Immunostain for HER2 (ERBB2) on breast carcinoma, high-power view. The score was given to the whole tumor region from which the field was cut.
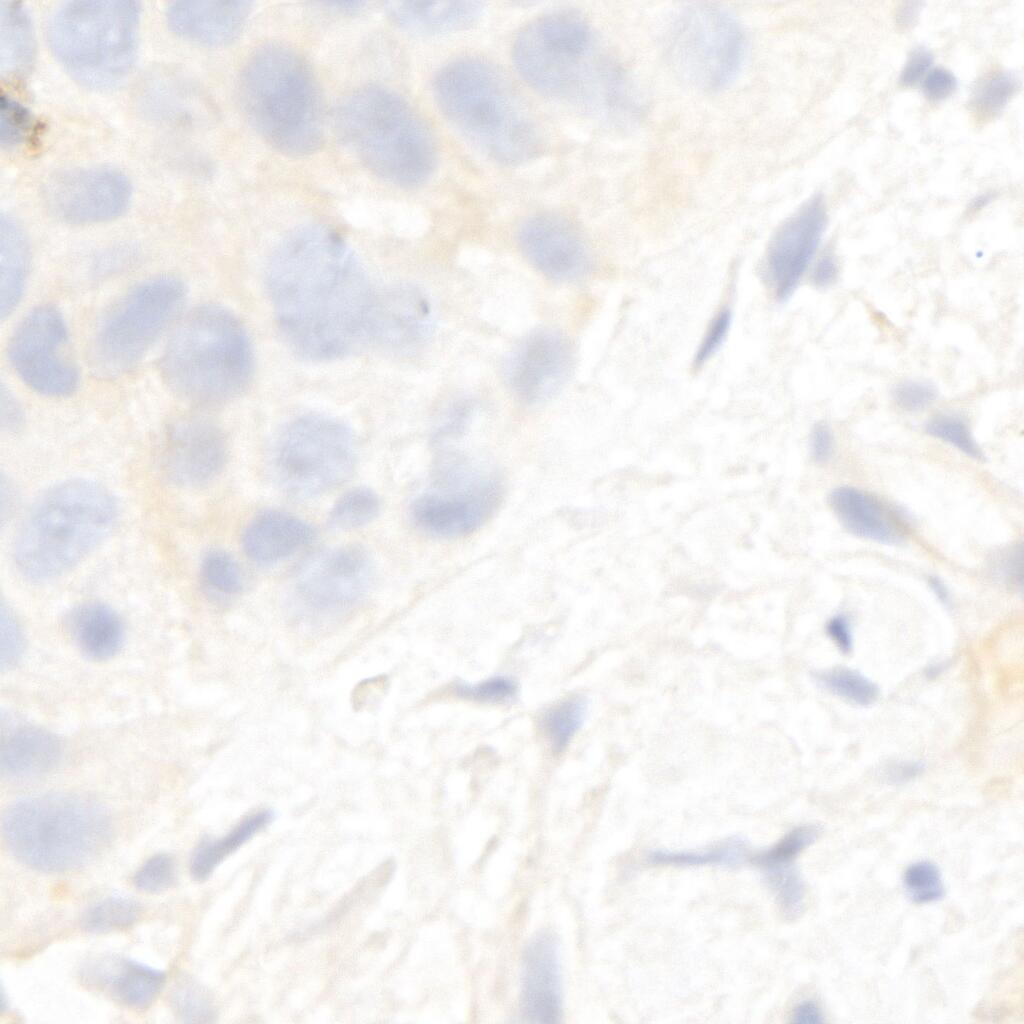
HER2 score of the region: 0
Interpretation: negative